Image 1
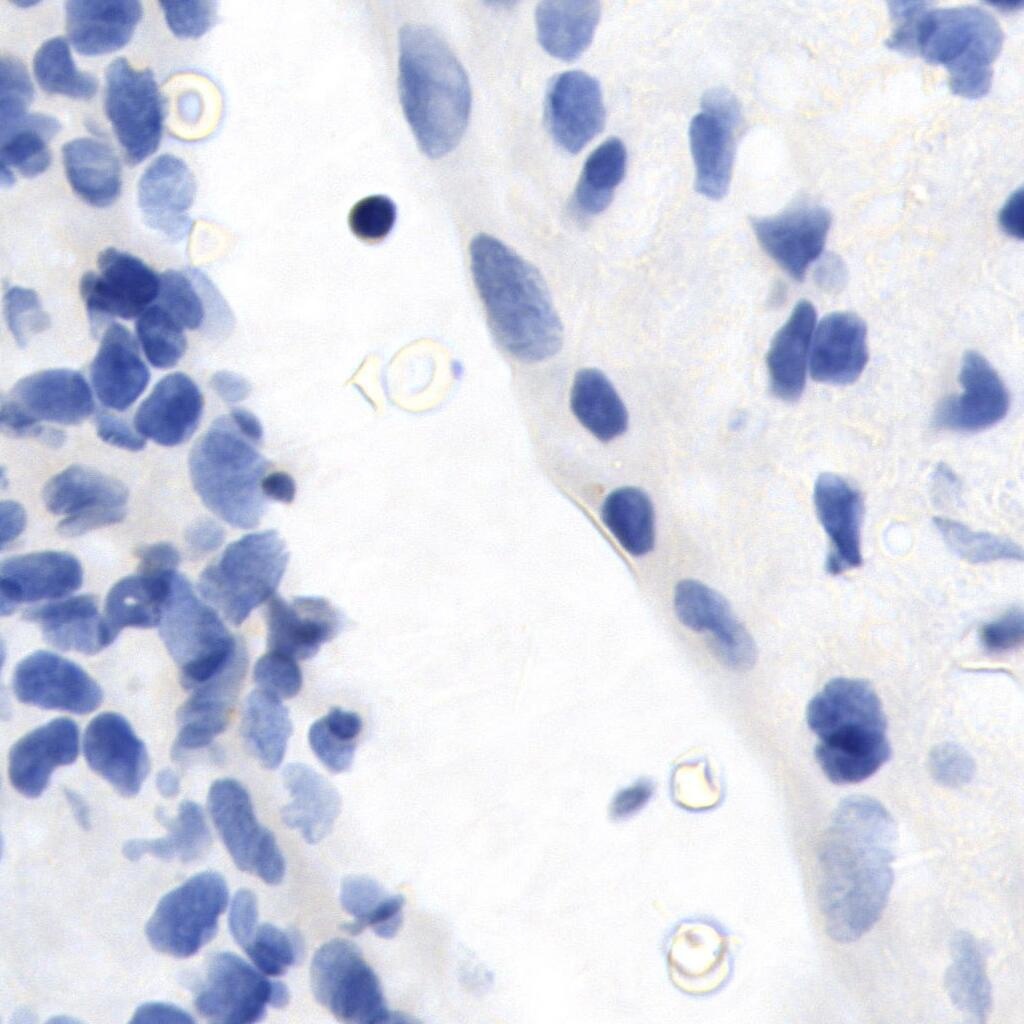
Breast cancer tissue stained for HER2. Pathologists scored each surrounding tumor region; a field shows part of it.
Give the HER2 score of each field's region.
The region scores 0, which is negative. One field does not decide a patient's score, which is read over all tumor cells in the specimen.
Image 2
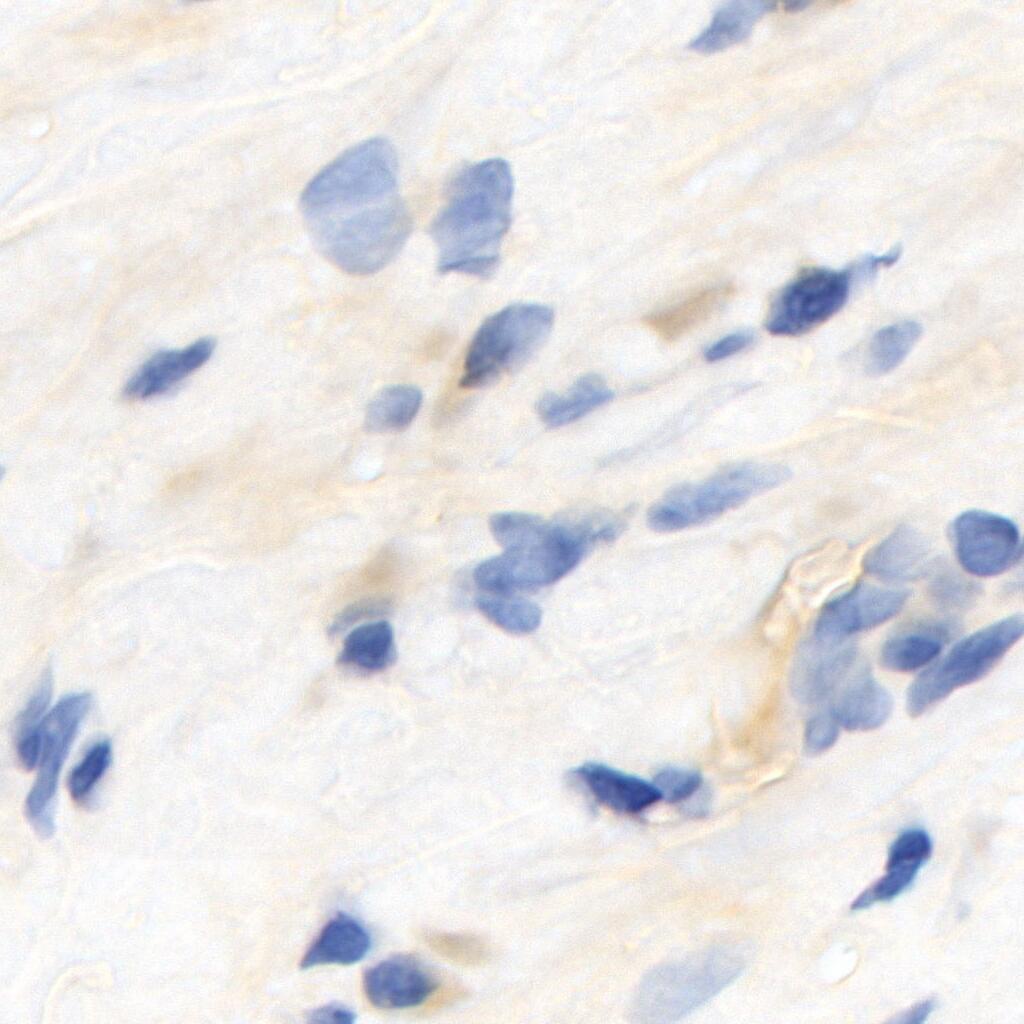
The region scores 0, which is negative.
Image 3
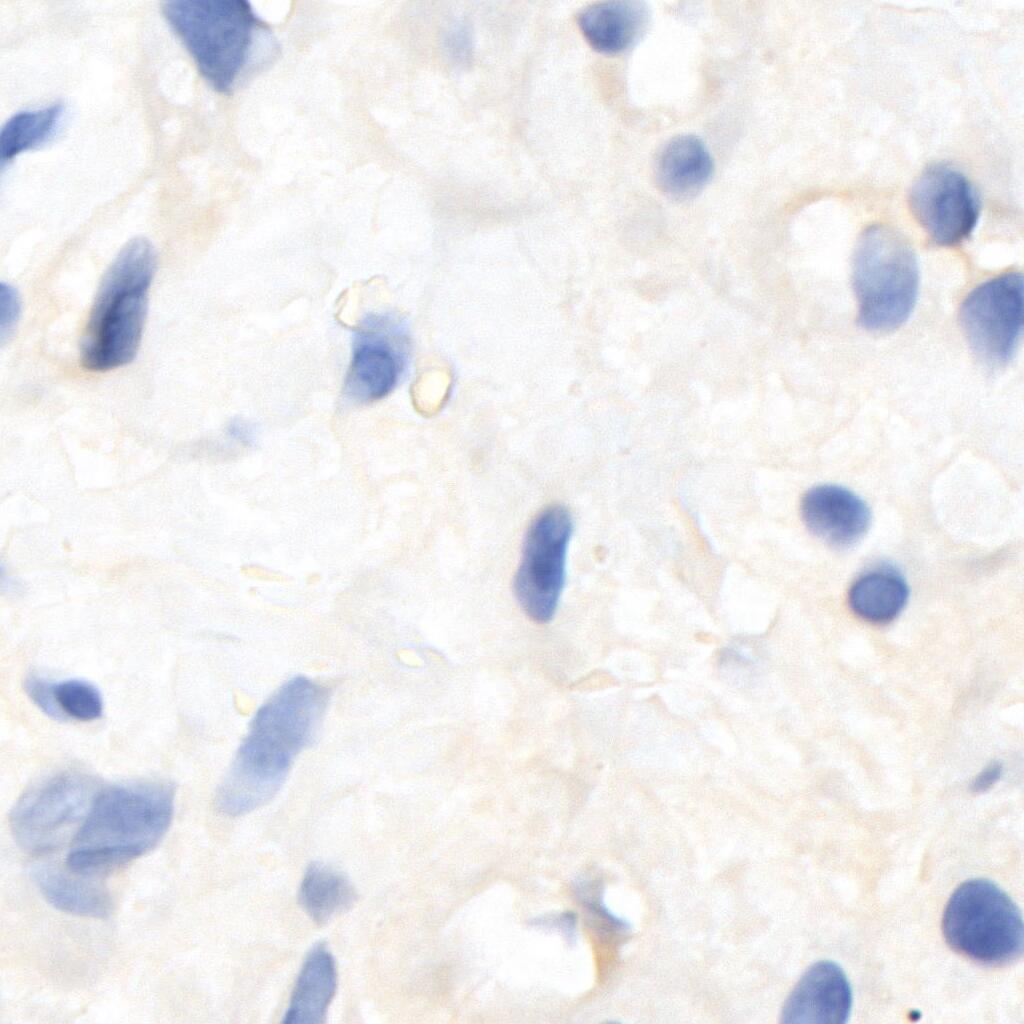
Region's HER2 IHC score: 0, negative.
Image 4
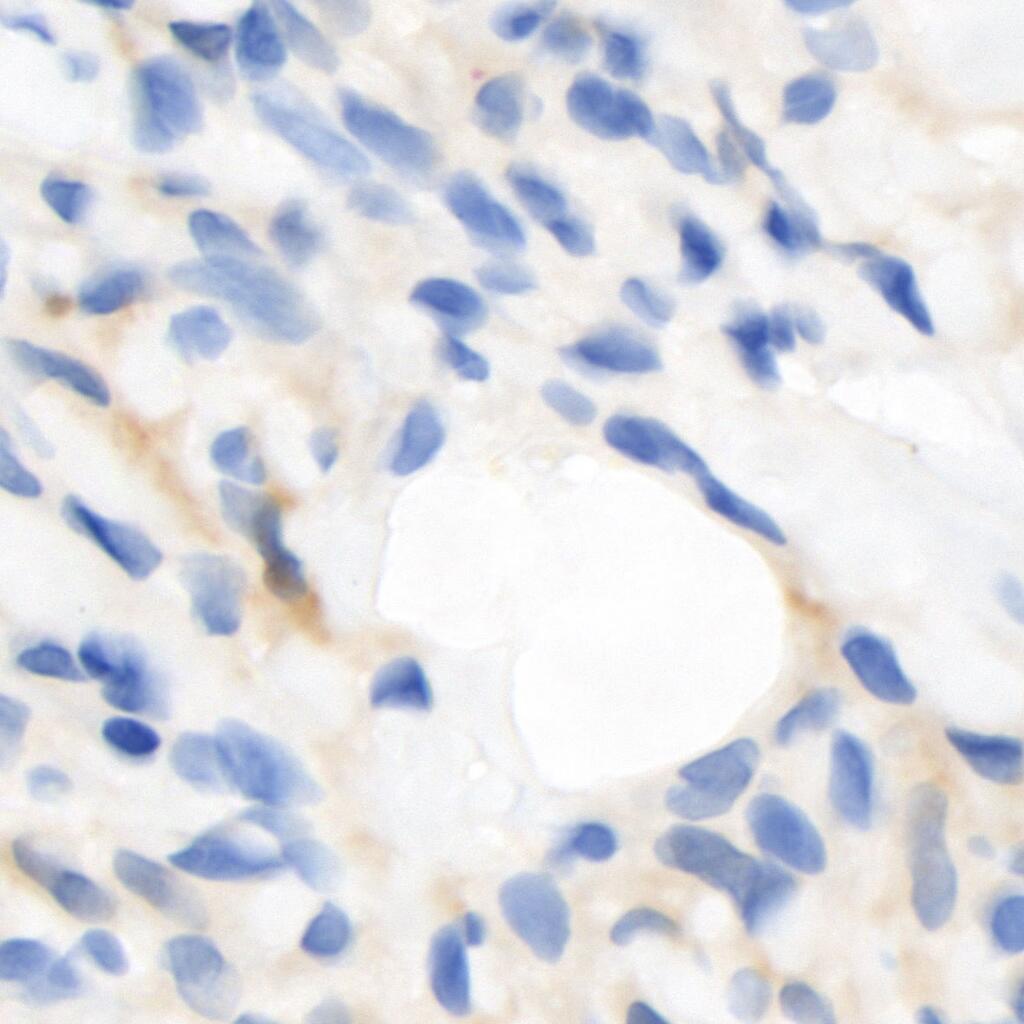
The region is negative for HER2 by immunohistochemistry (score 0).